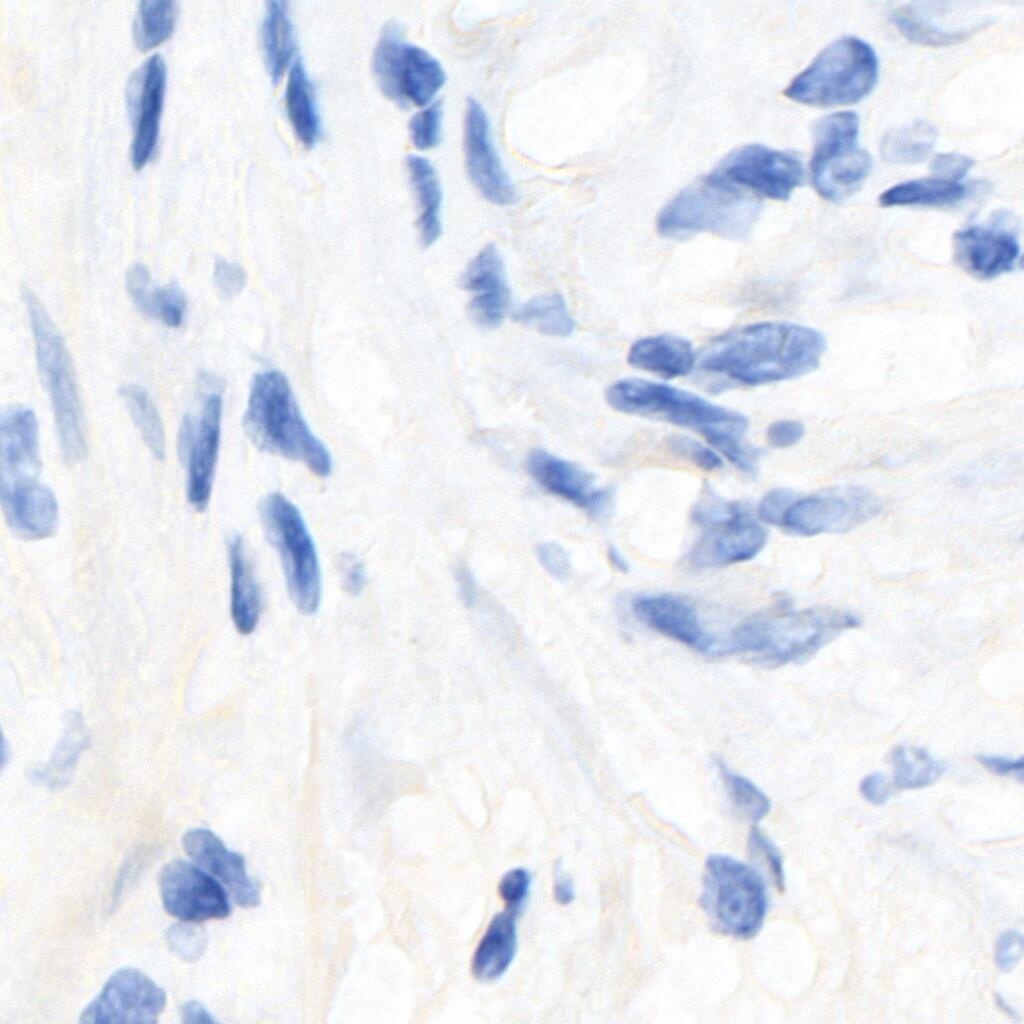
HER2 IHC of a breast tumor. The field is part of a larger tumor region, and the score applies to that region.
HER2 score of the region: 0
Interpretation: negative